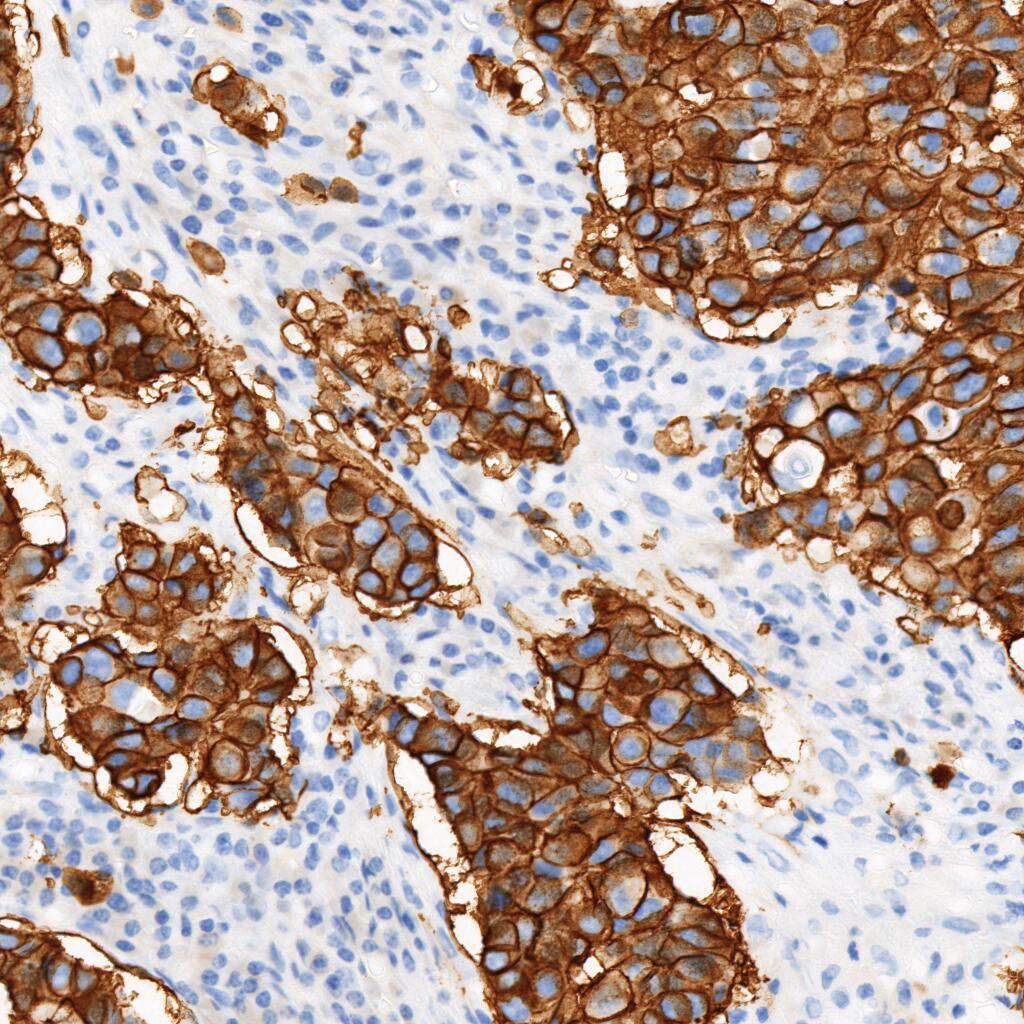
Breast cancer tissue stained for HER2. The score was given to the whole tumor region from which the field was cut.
IHC score of the tumor region: 3+, positive.